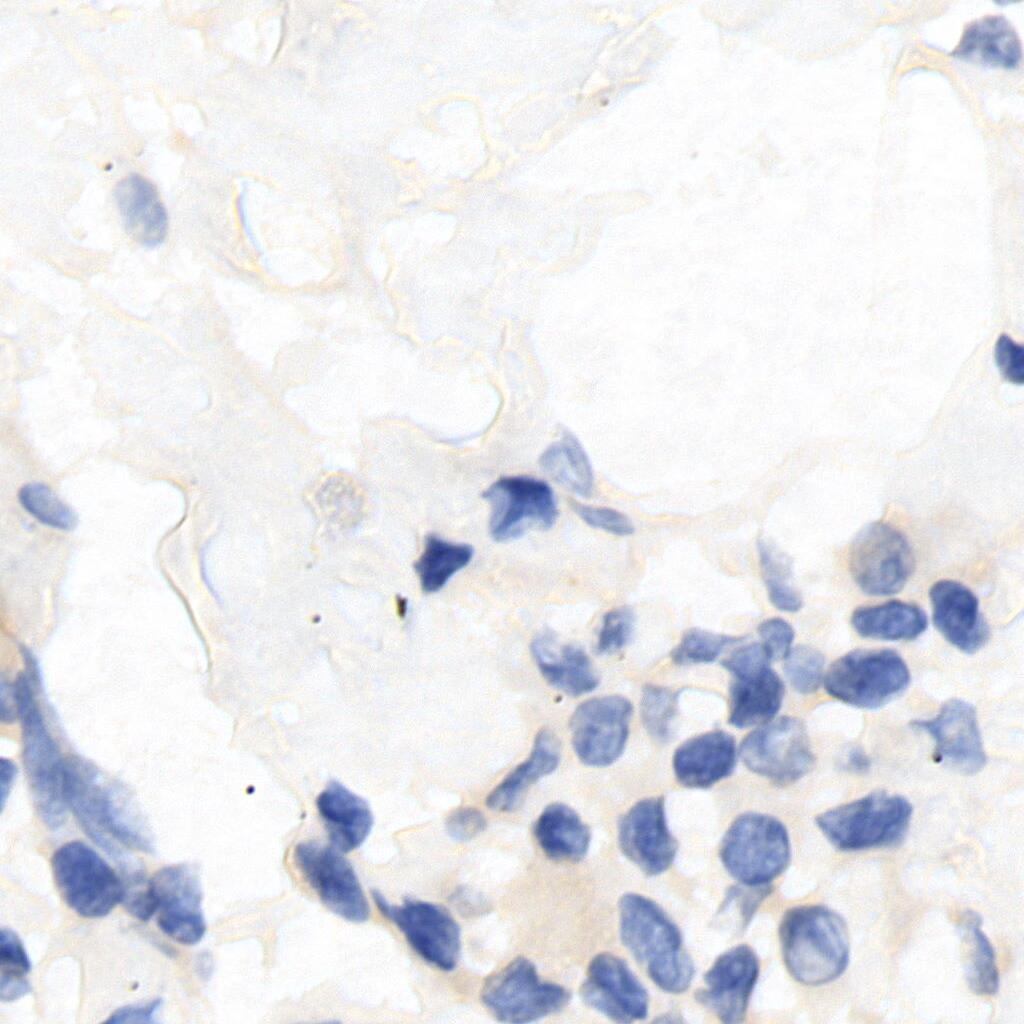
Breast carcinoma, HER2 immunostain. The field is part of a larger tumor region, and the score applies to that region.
The region scores 0, which is negative. One field does not decide a patient's score, which is read over all tumor cells in the specimen.